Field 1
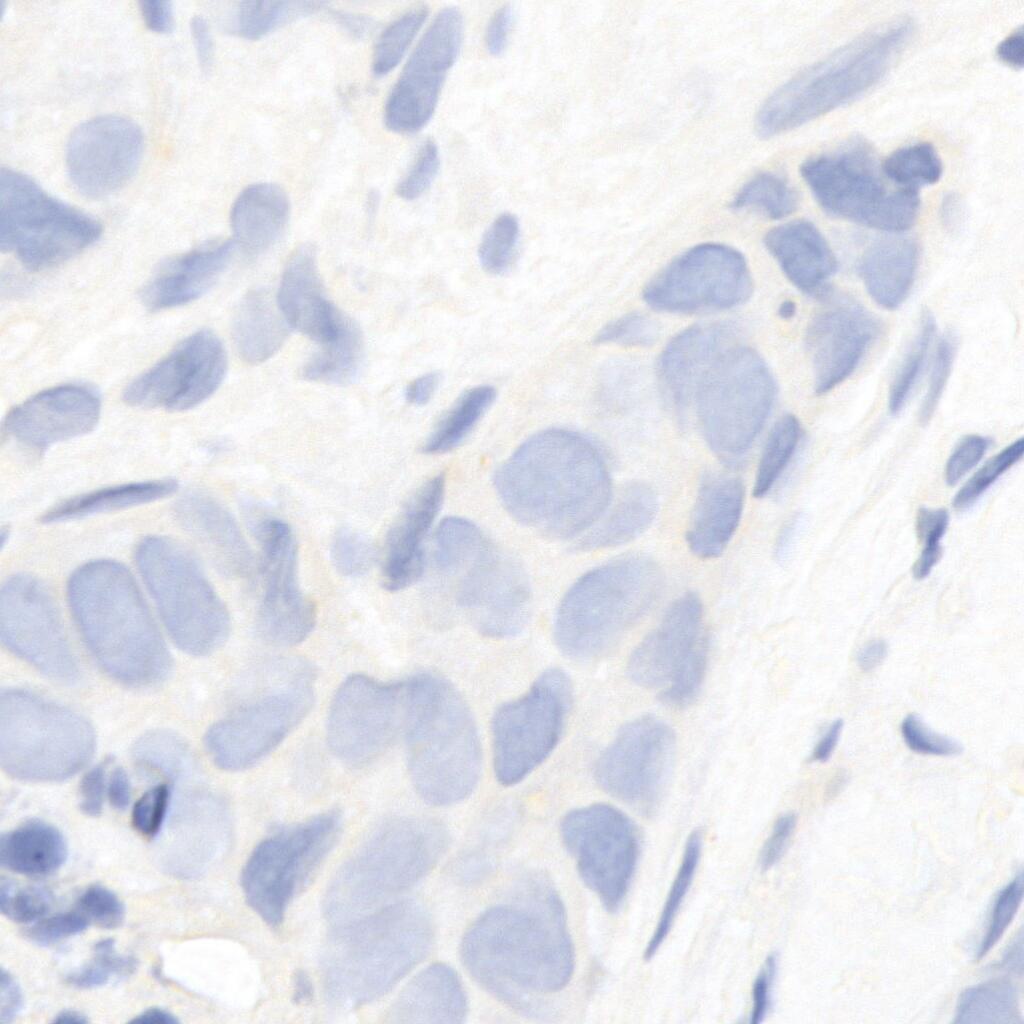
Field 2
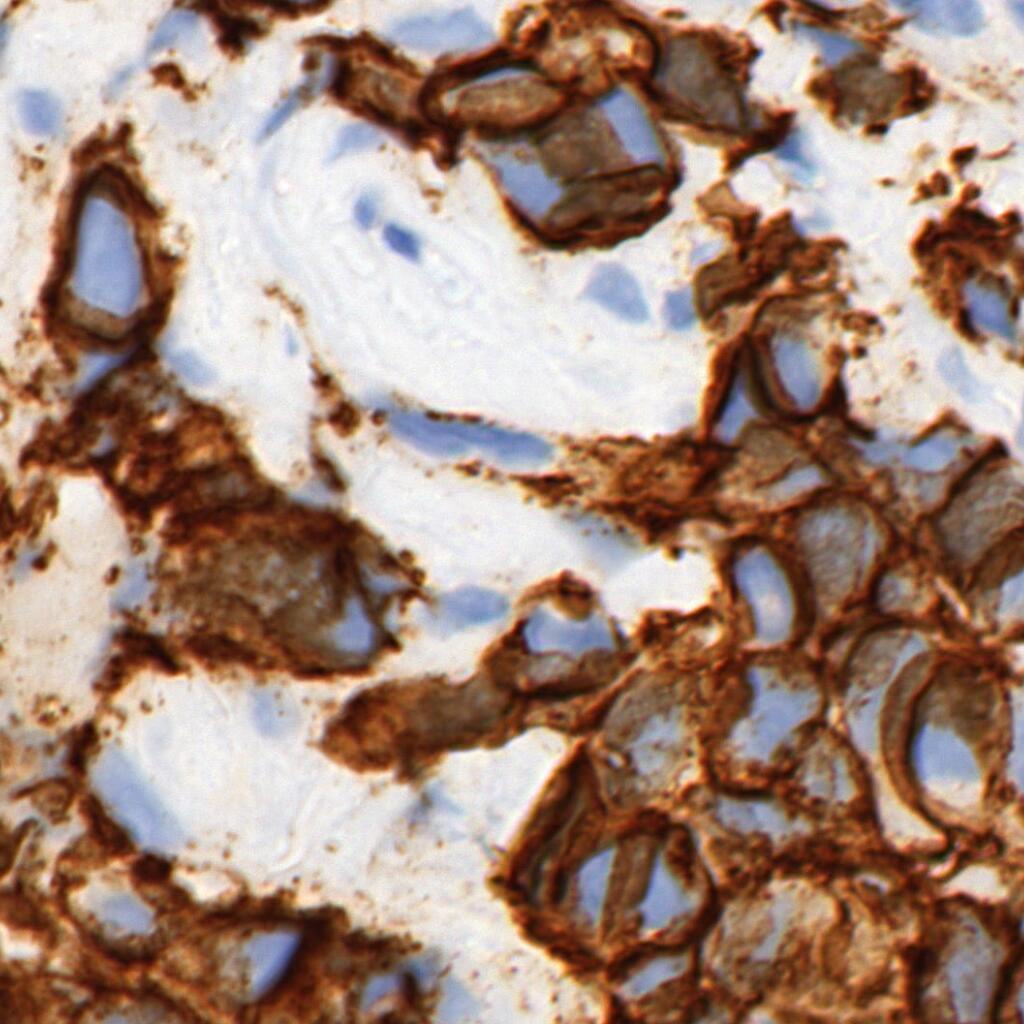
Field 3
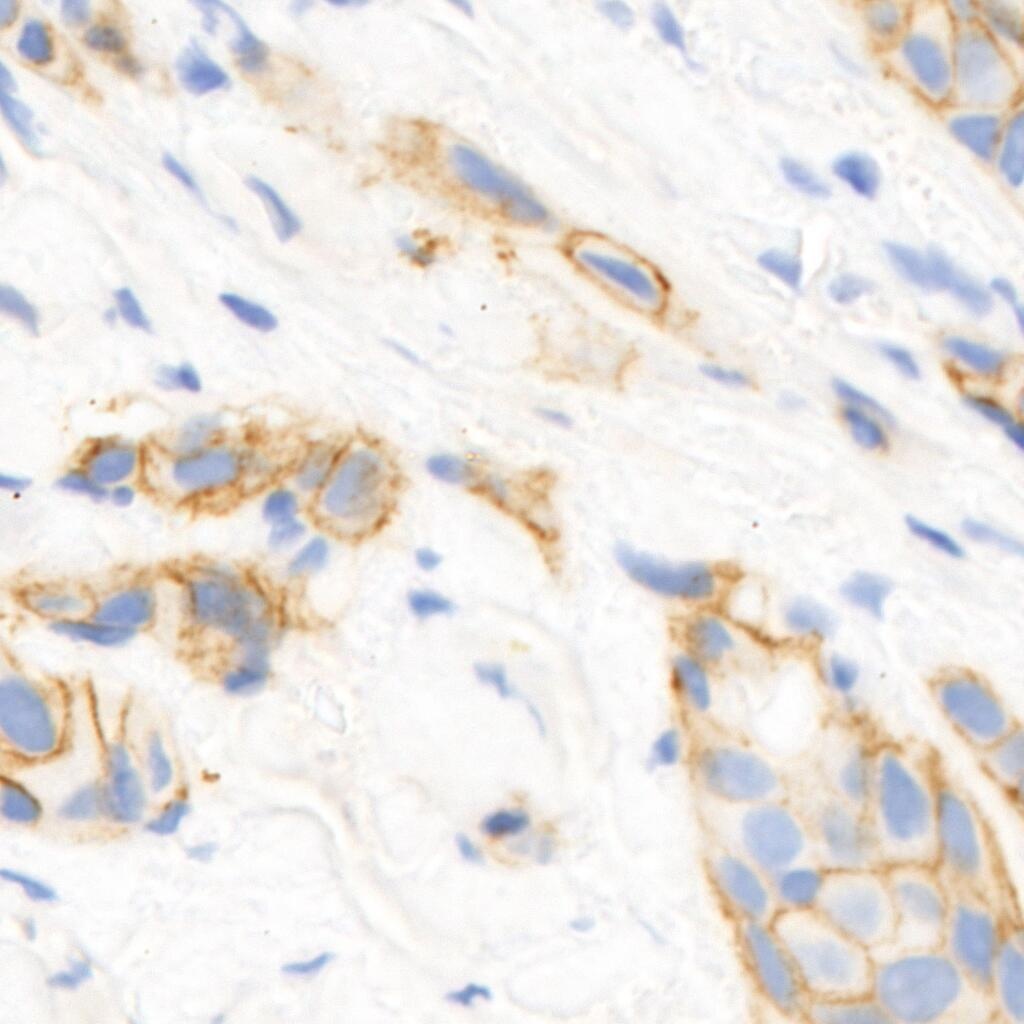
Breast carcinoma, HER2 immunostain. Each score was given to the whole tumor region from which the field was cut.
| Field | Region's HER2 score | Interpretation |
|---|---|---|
| 1 | 0 | negative |
| 2 | 3+ | positive |
| 3 | 2+ | equivocal |